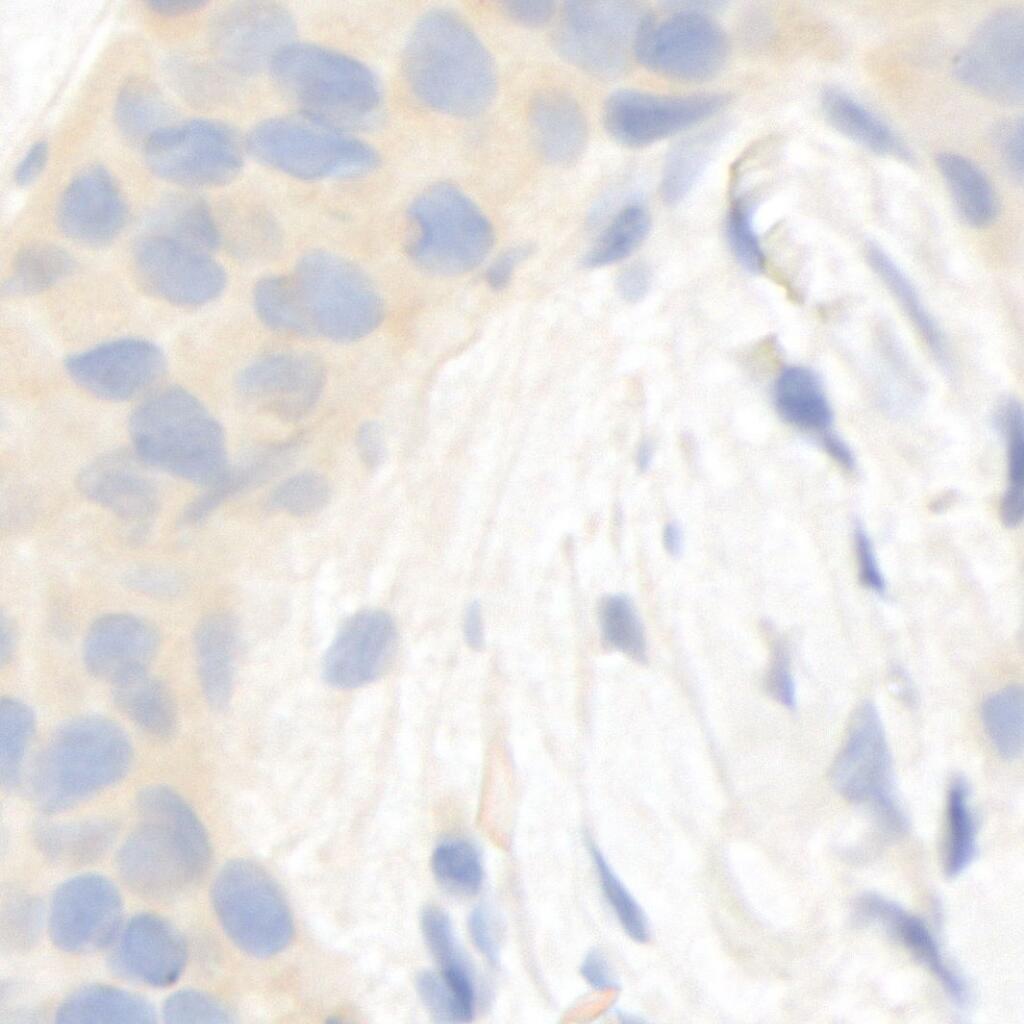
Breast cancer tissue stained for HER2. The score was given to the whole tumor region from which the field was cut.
HER2 score of the region: 0
Interpretation: negative